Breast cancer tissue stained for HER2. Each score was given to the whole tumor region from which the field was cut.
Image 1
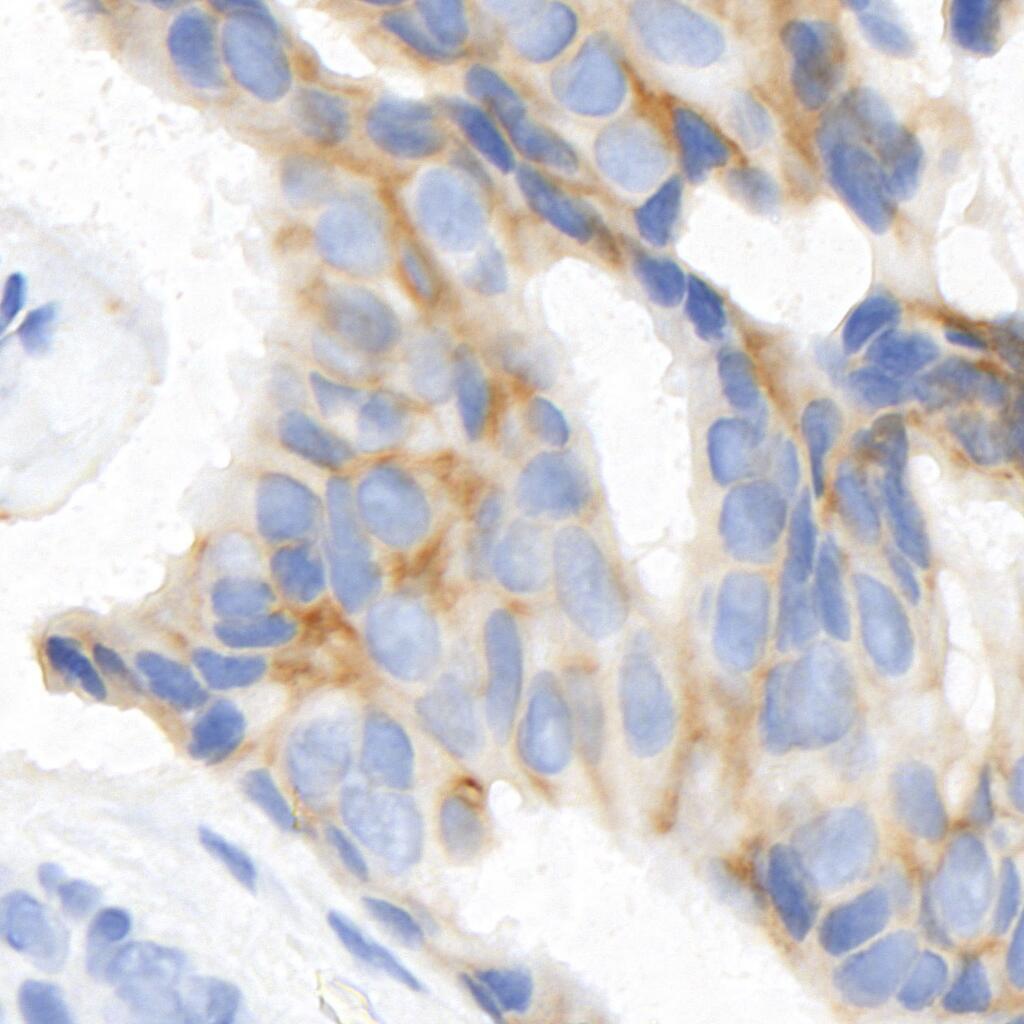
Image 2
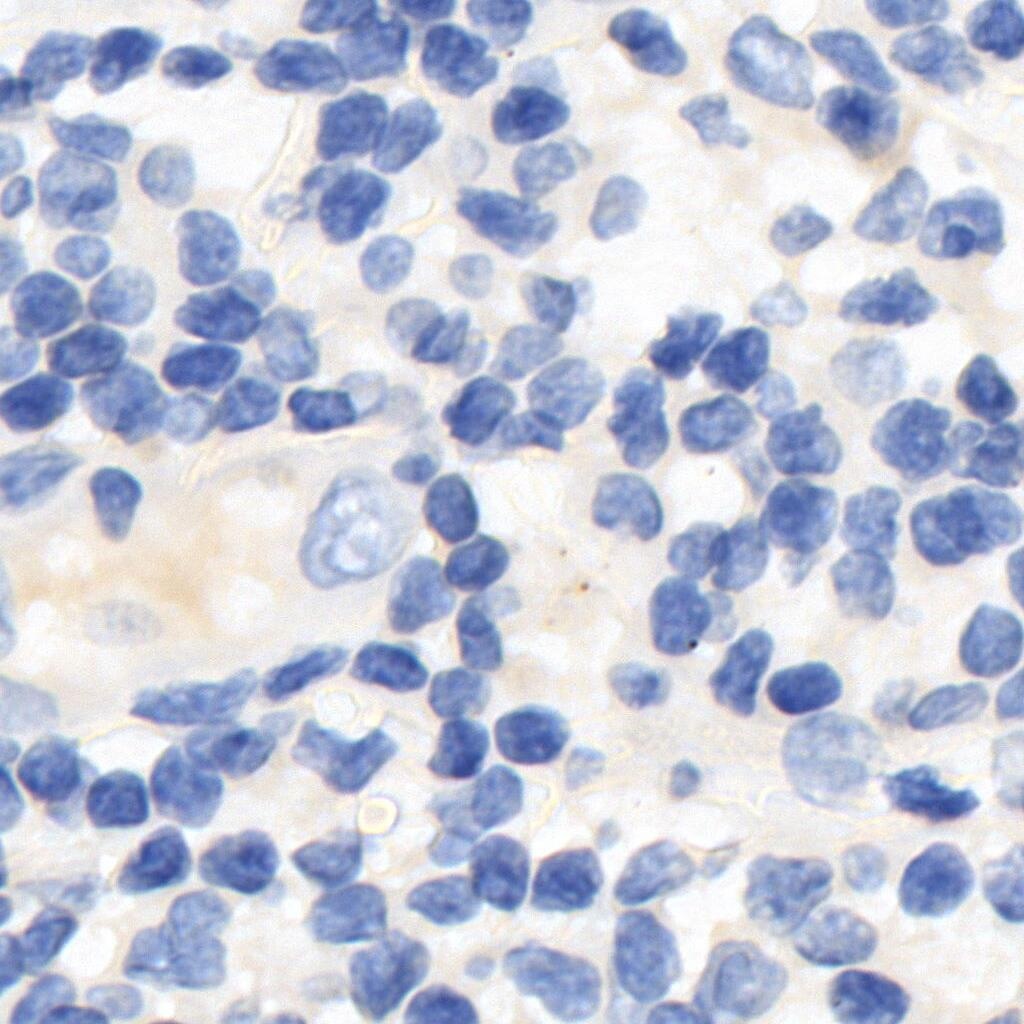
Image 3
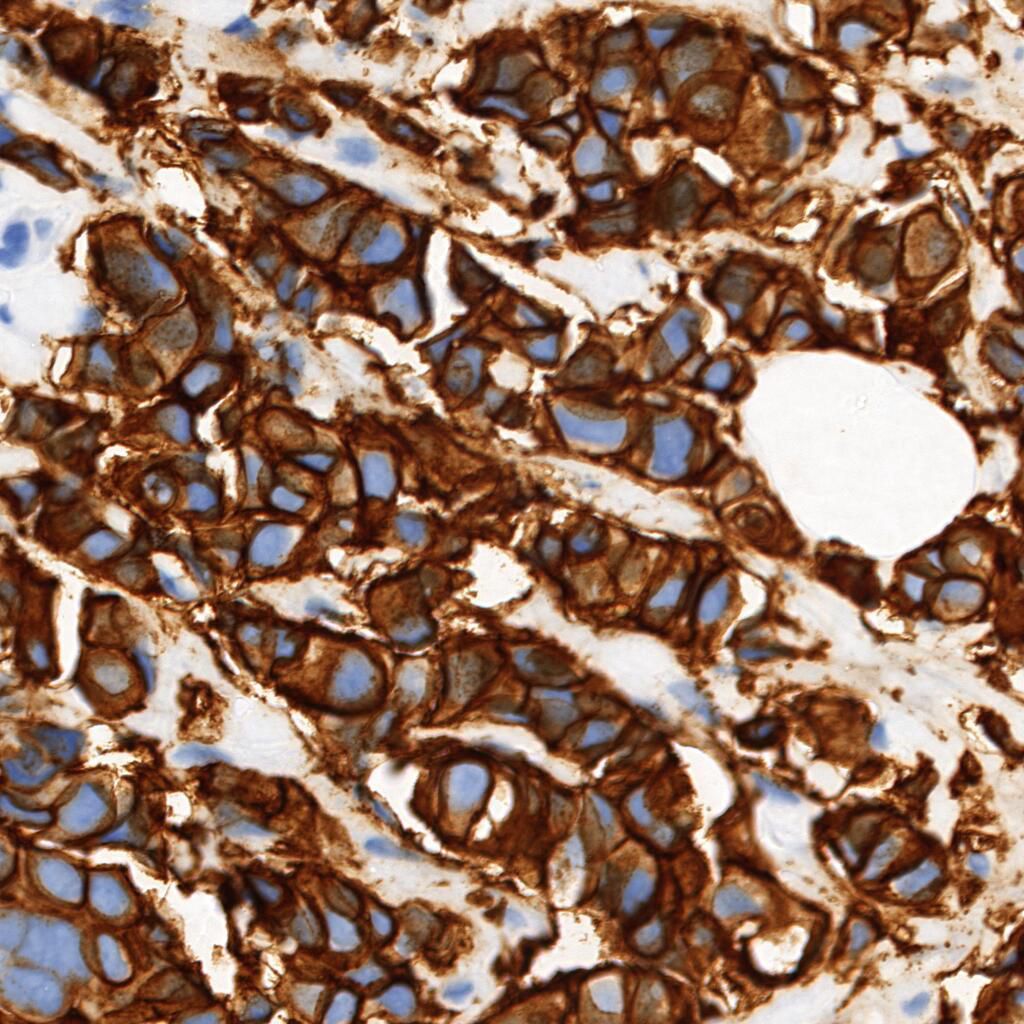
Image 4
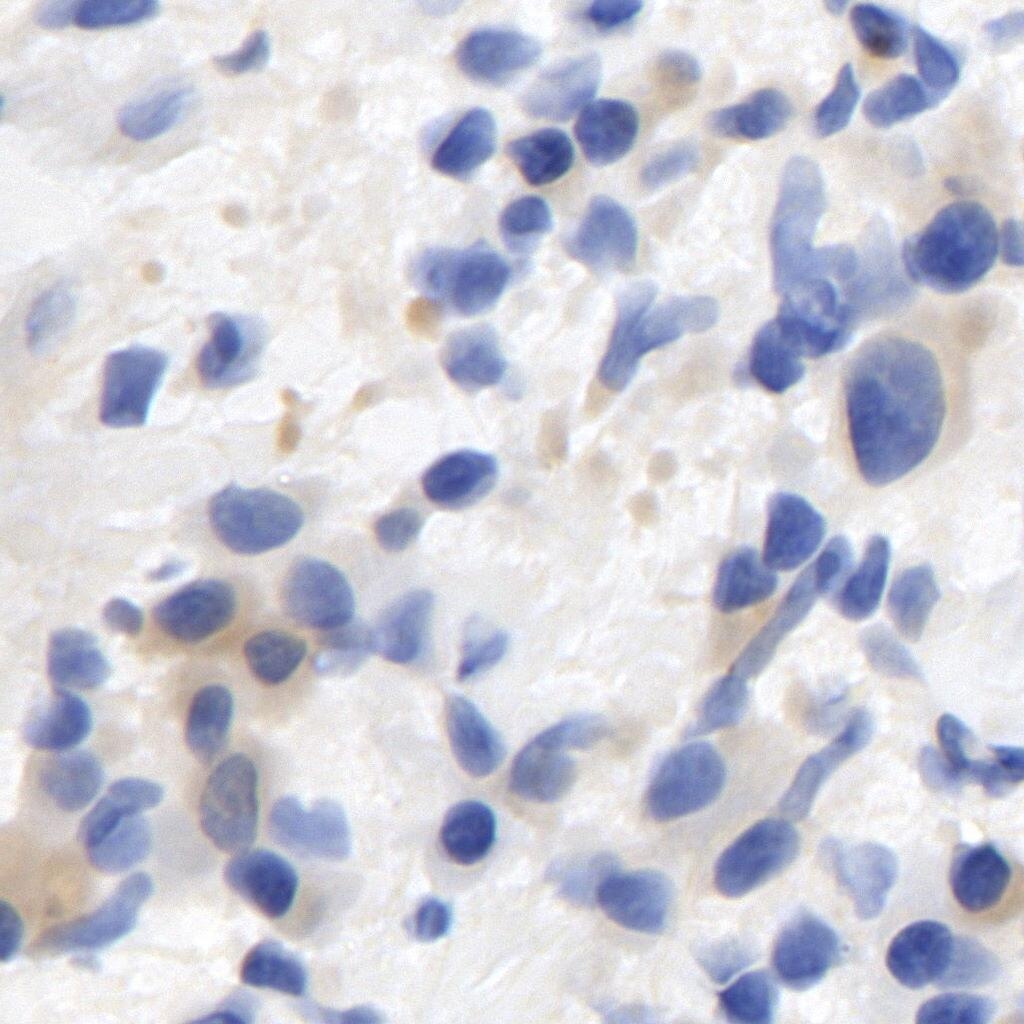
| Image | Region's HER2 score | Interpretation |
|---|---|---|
| 1 | 1+ | negative |
| 2 | 0 | negative |
| 3 | 3+ | positive |
| 4 | 0 | negative |